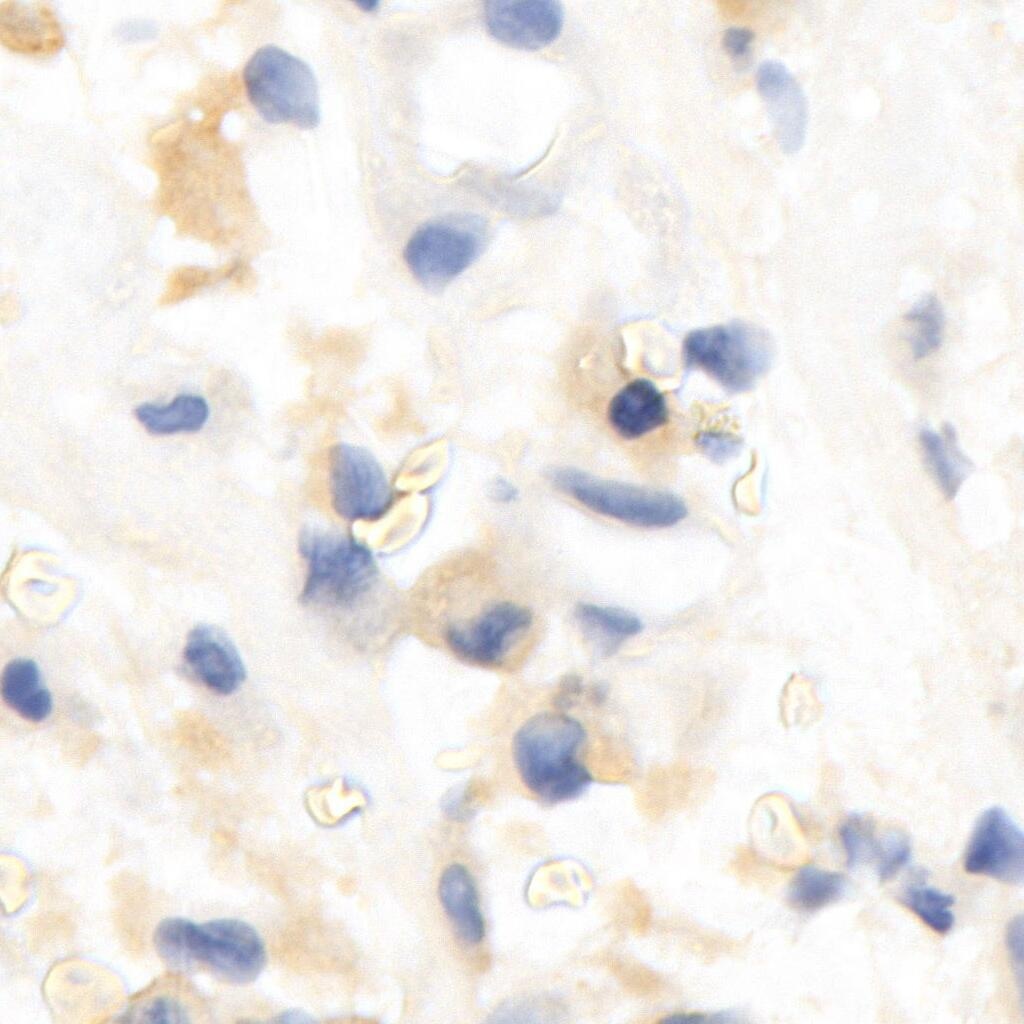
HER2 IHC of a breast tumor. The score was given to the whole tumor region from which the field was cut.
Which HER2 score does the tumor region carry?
The region scores 0, which is negative.